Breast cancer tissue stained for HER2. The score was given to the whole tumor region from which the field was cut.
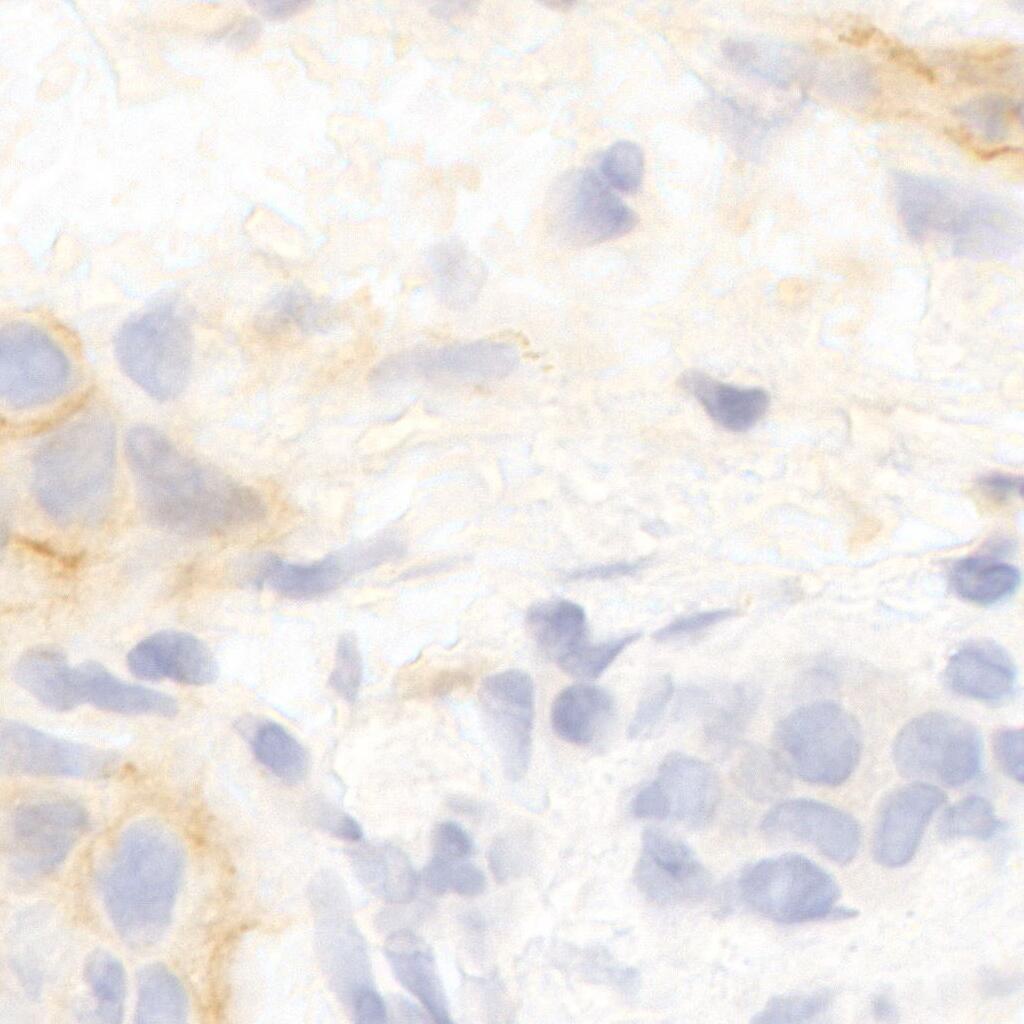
The region scores 1+, a score defined as faint or weak, incomplete membrane staining. The result is negative.